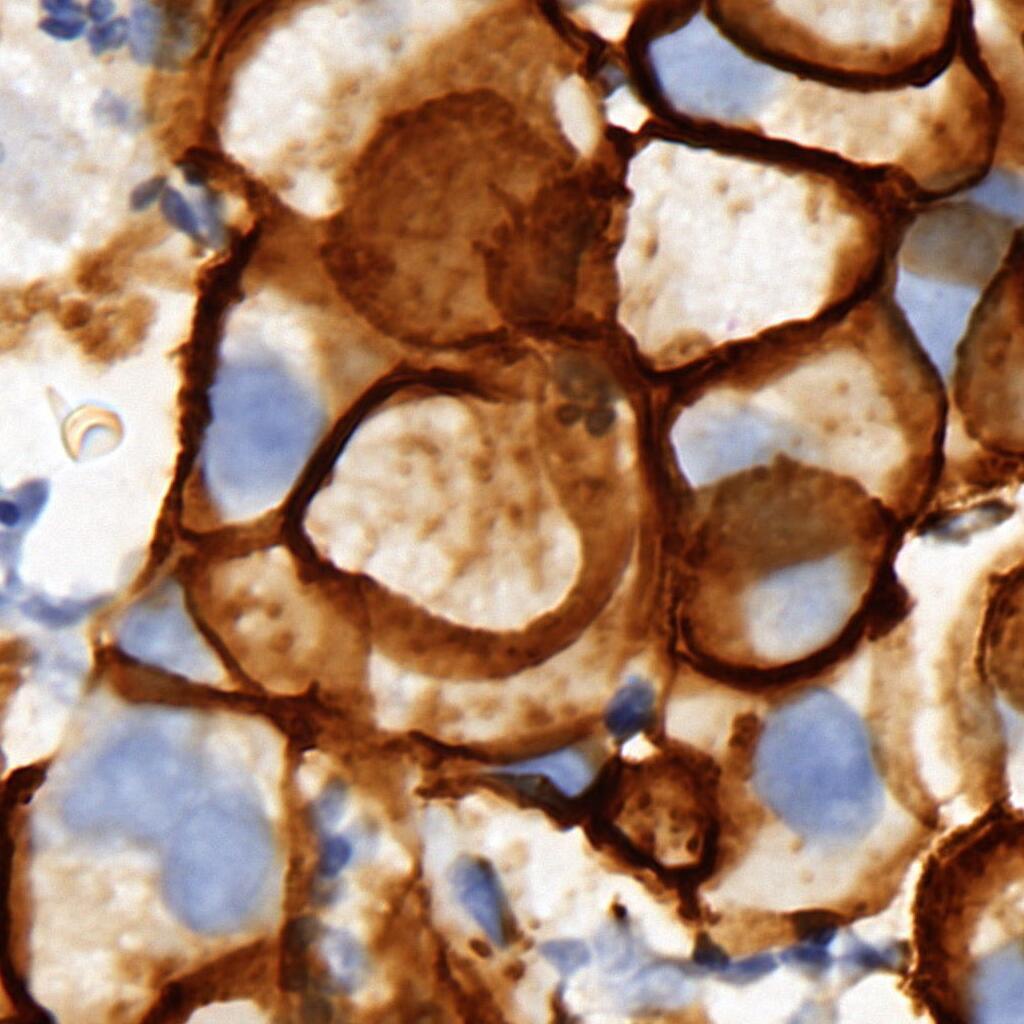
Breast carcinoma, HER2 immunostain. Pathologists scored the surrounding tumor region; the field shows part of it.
HER2 score of the region: 3+
Interpretation: positive